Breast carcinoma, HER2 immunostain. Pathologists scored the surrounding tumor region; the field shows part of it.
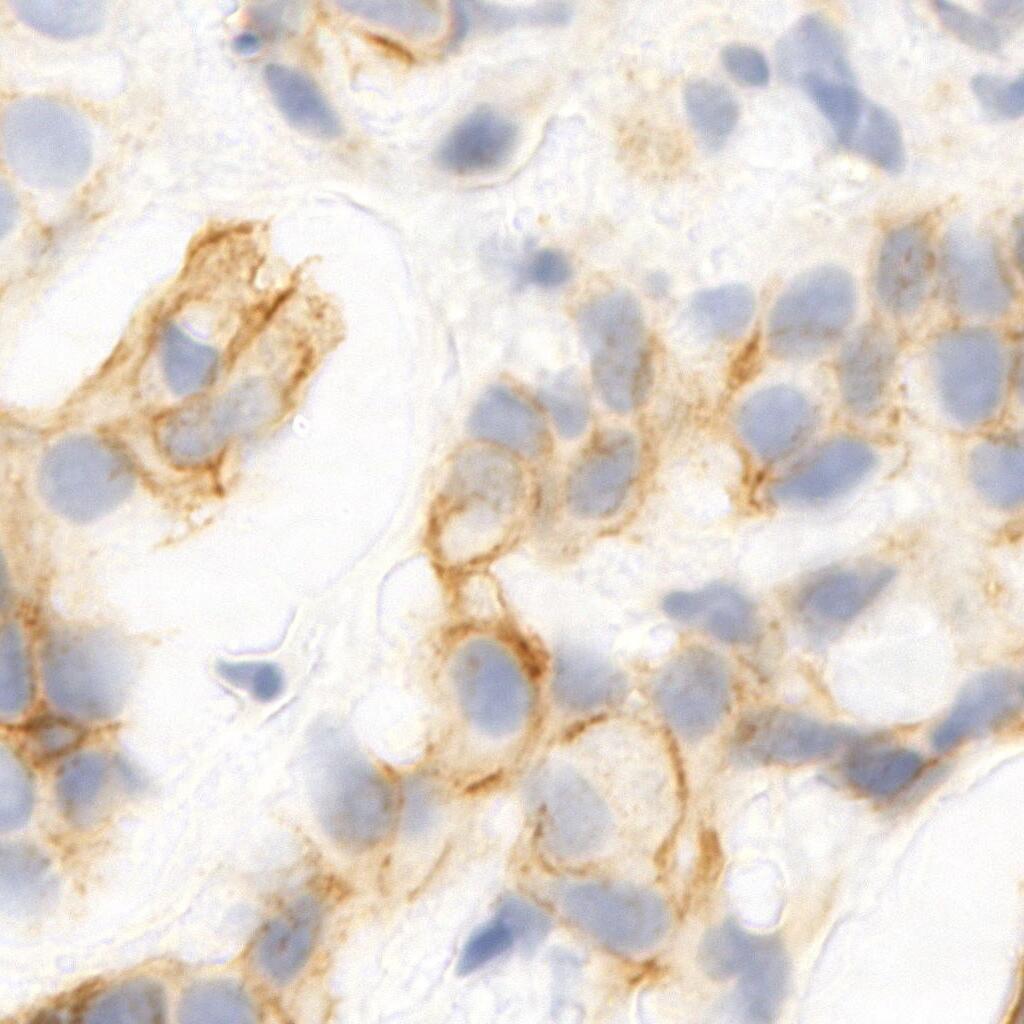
HER2 score of the region: 1+
Interpretation: negative